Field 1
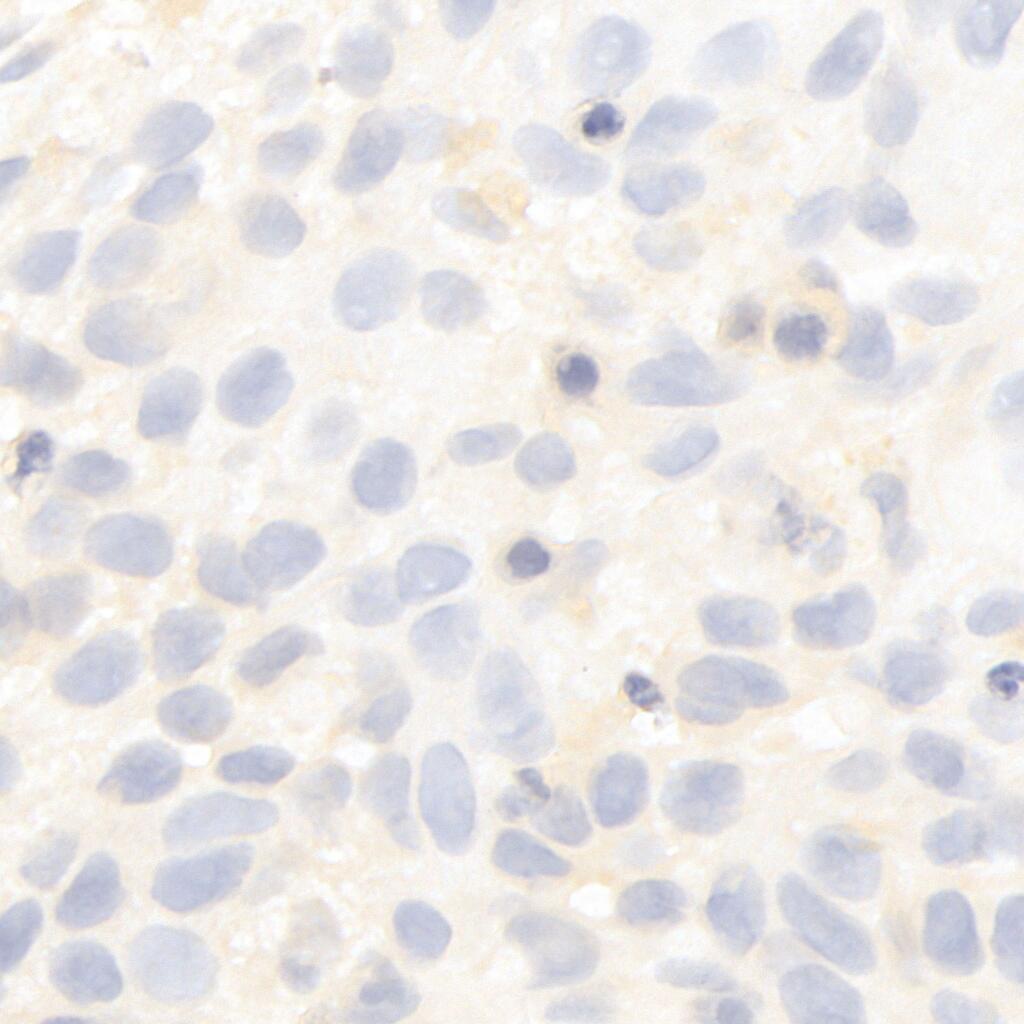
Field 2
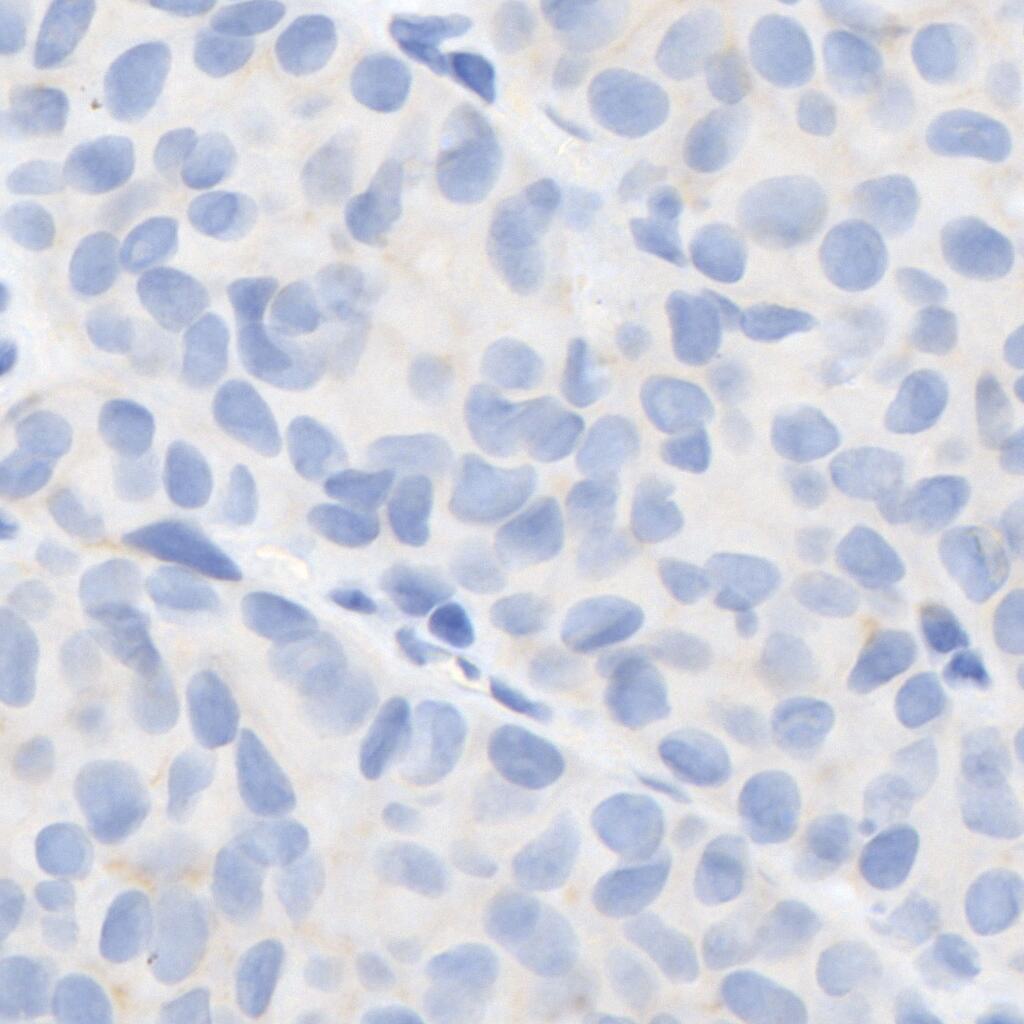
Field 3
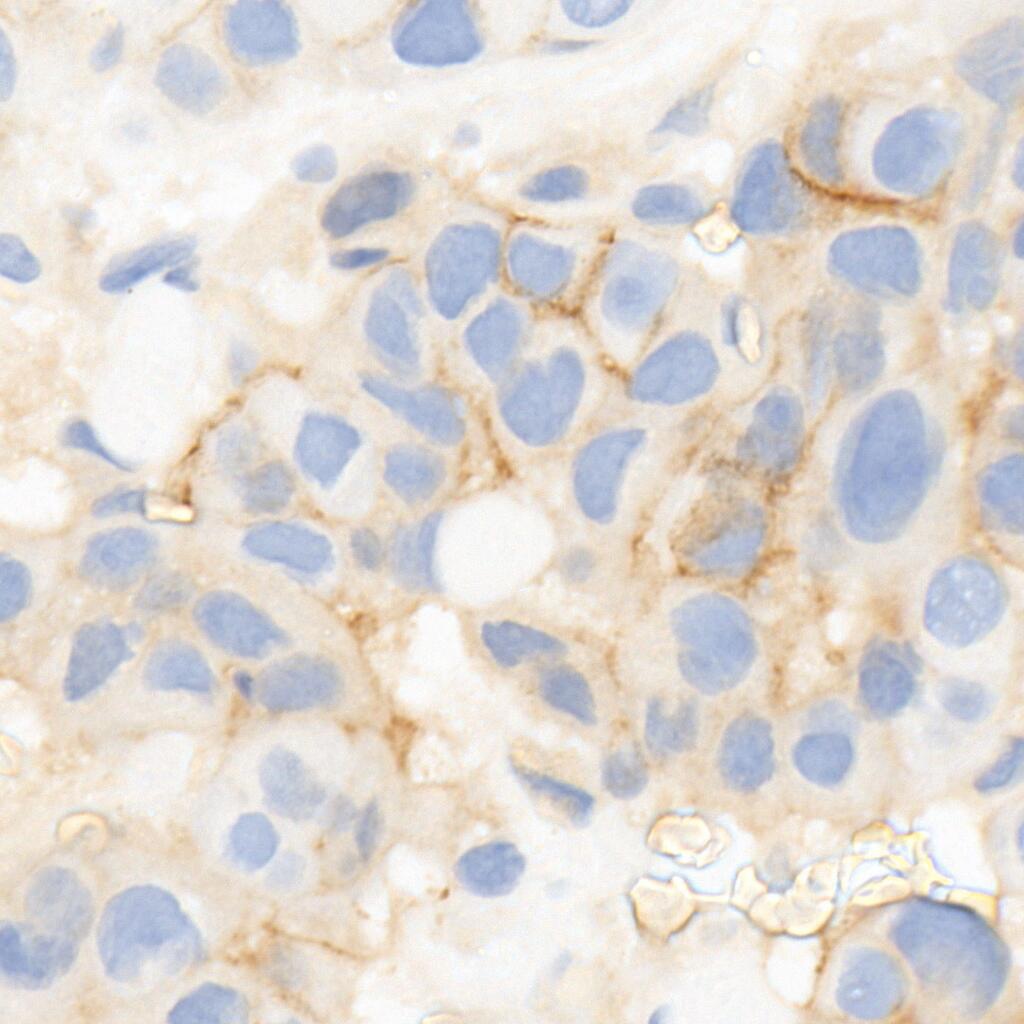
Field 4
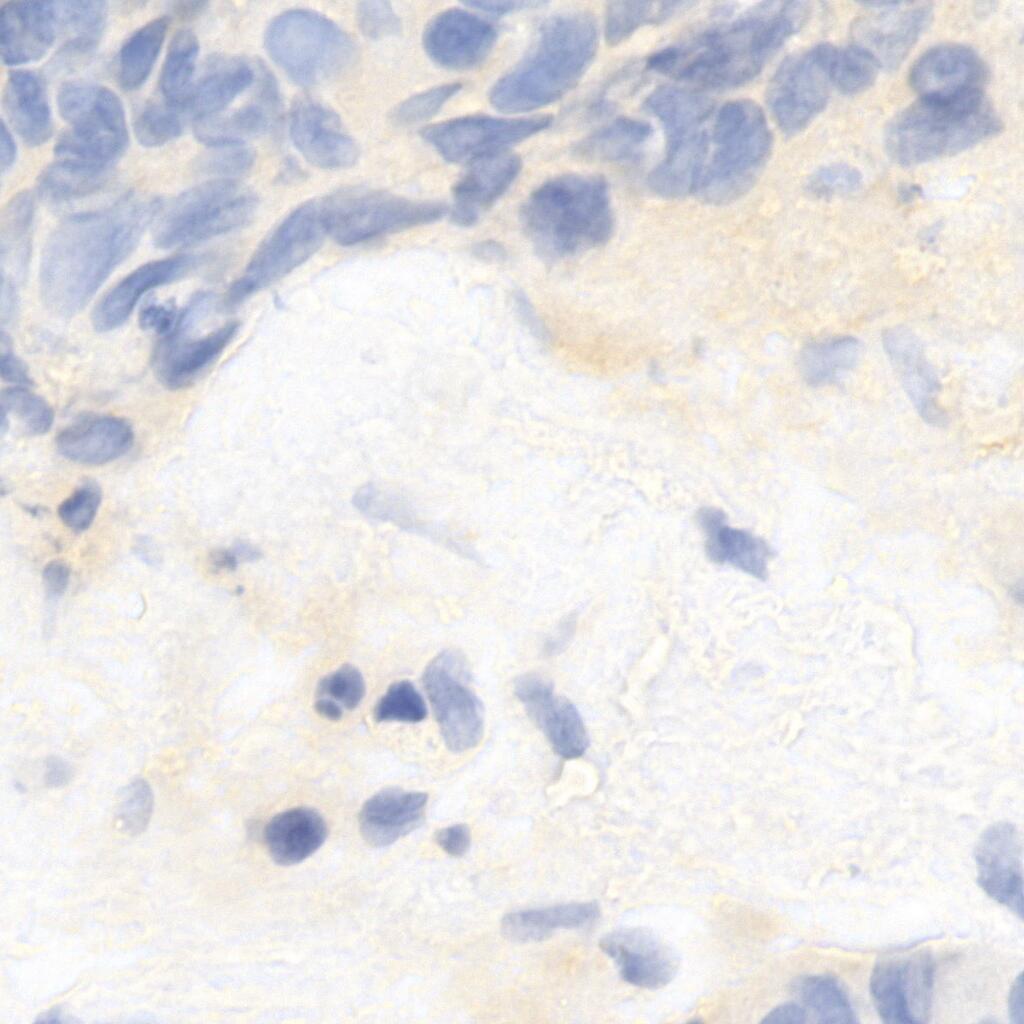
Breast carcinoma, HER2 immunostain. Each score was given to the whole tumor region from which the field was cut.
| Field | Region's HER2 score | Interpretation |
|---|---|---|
| 1 | 0 | negative |
| 2 | 0 | negative |
| 3 | 1+ | negative |
| 4 | 0 | negative |